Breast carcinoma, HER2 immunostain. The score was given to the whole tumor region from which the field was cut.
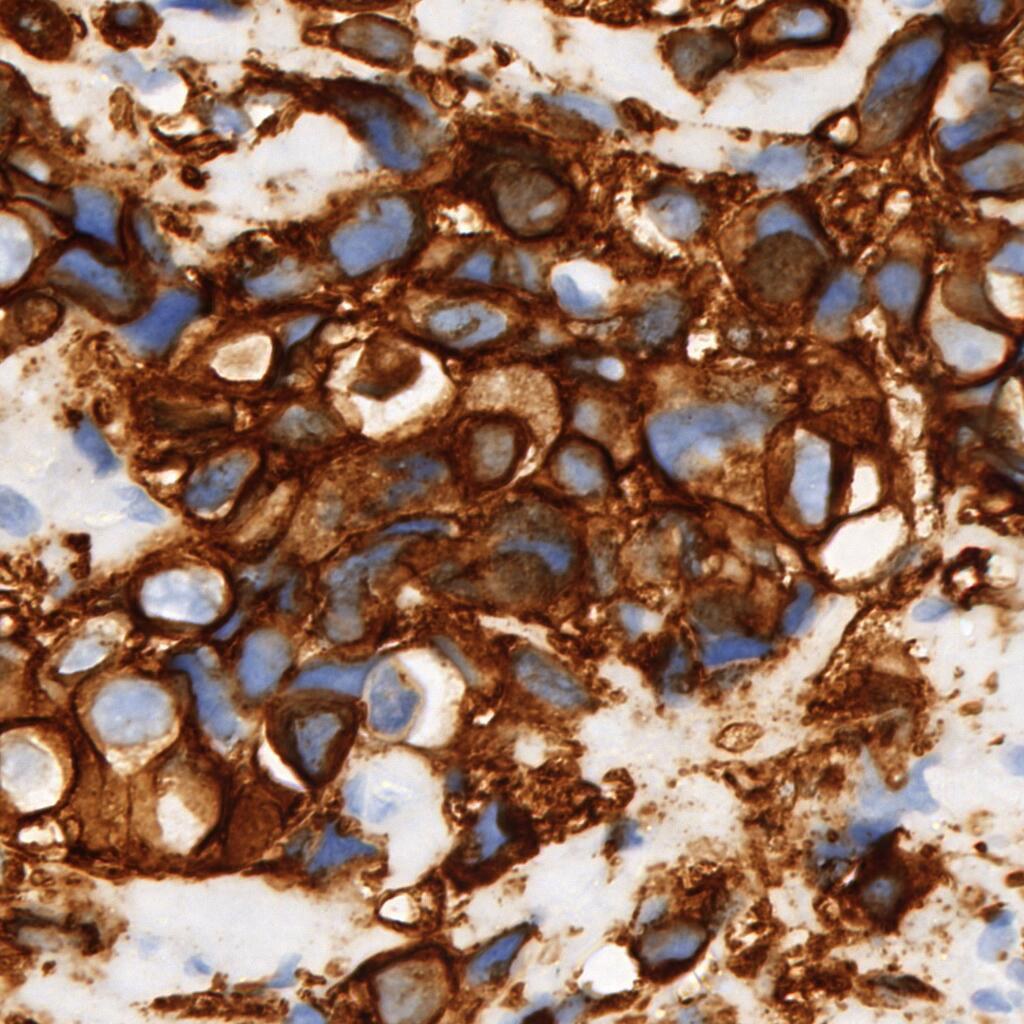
{"region_her2_score": "3+", "interpretation": "positive"}